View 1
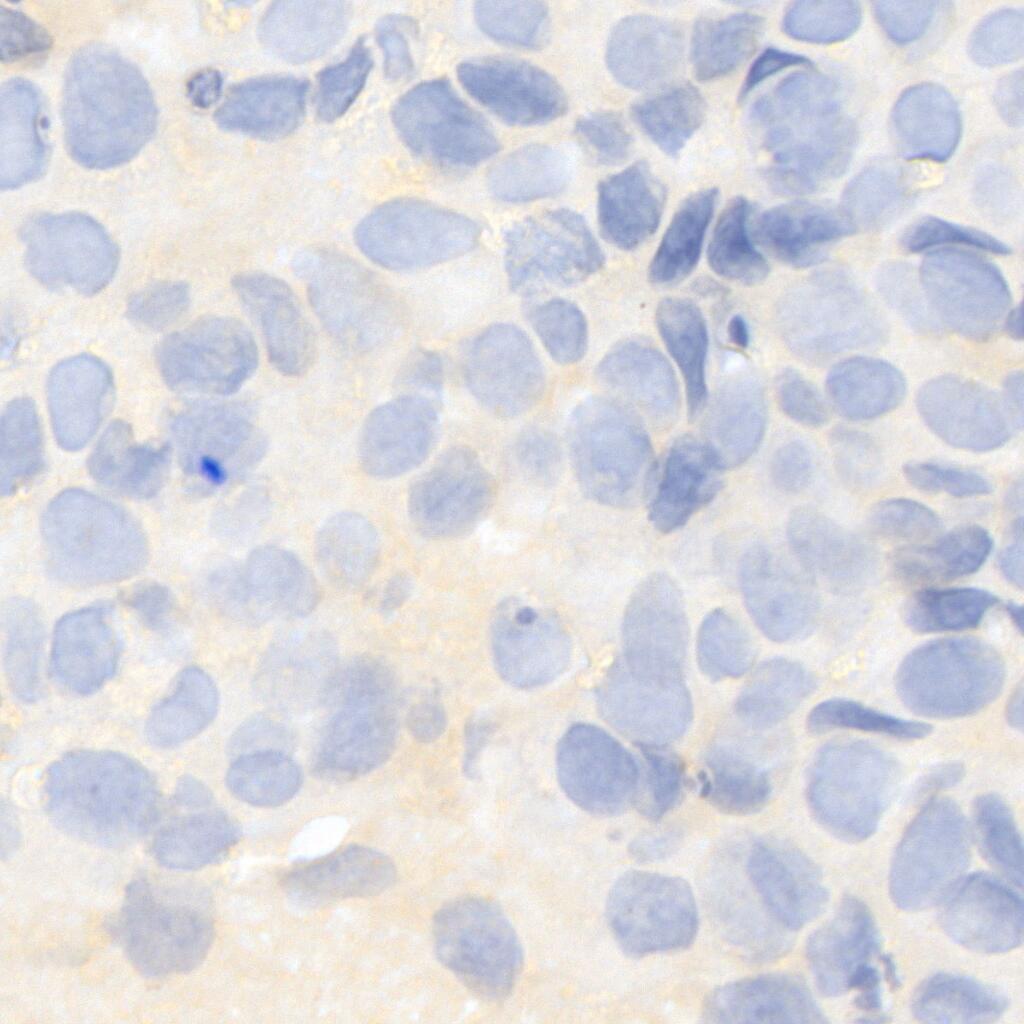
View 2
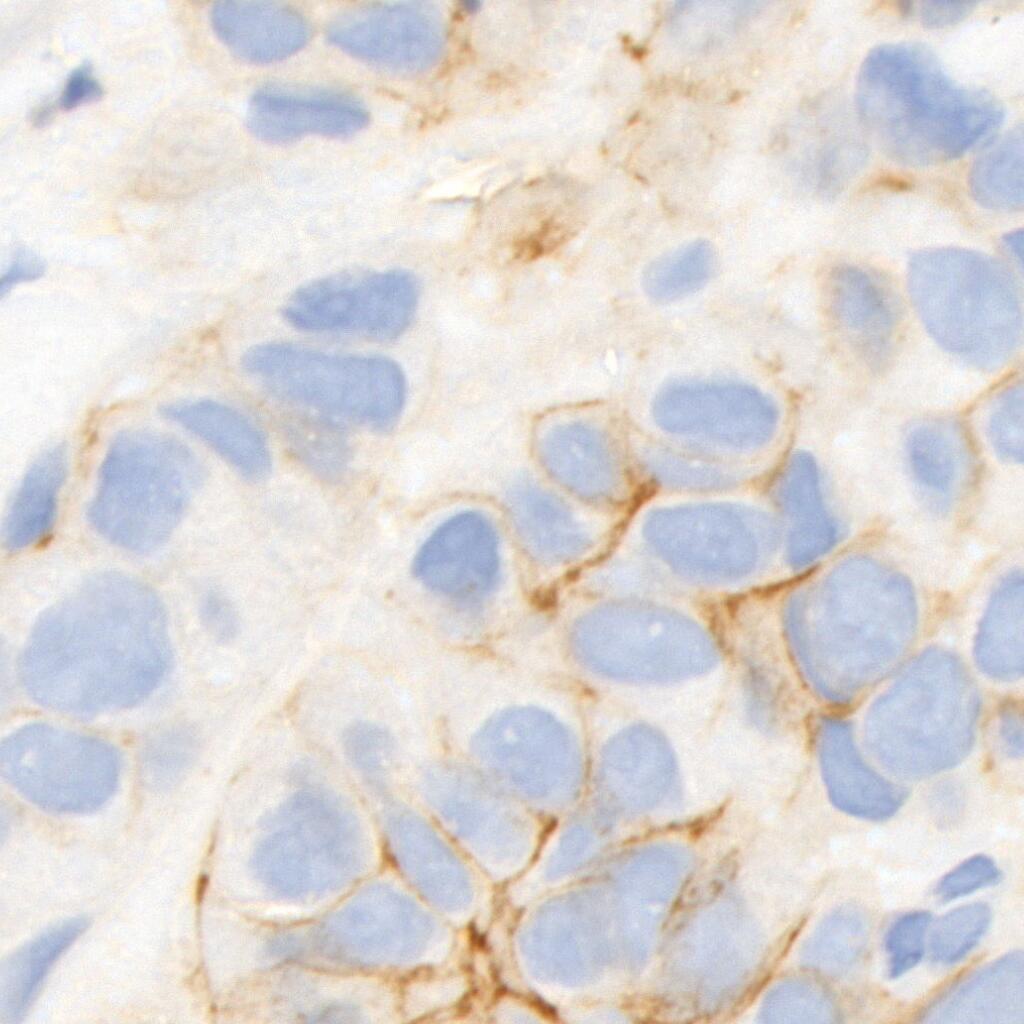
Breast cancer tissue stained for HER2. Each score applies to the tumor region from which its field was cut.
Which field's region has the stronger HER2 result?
The region of View 2 (1+) scores higher than the region of View 1 (0).
View 1: negative.
View 2: negative.